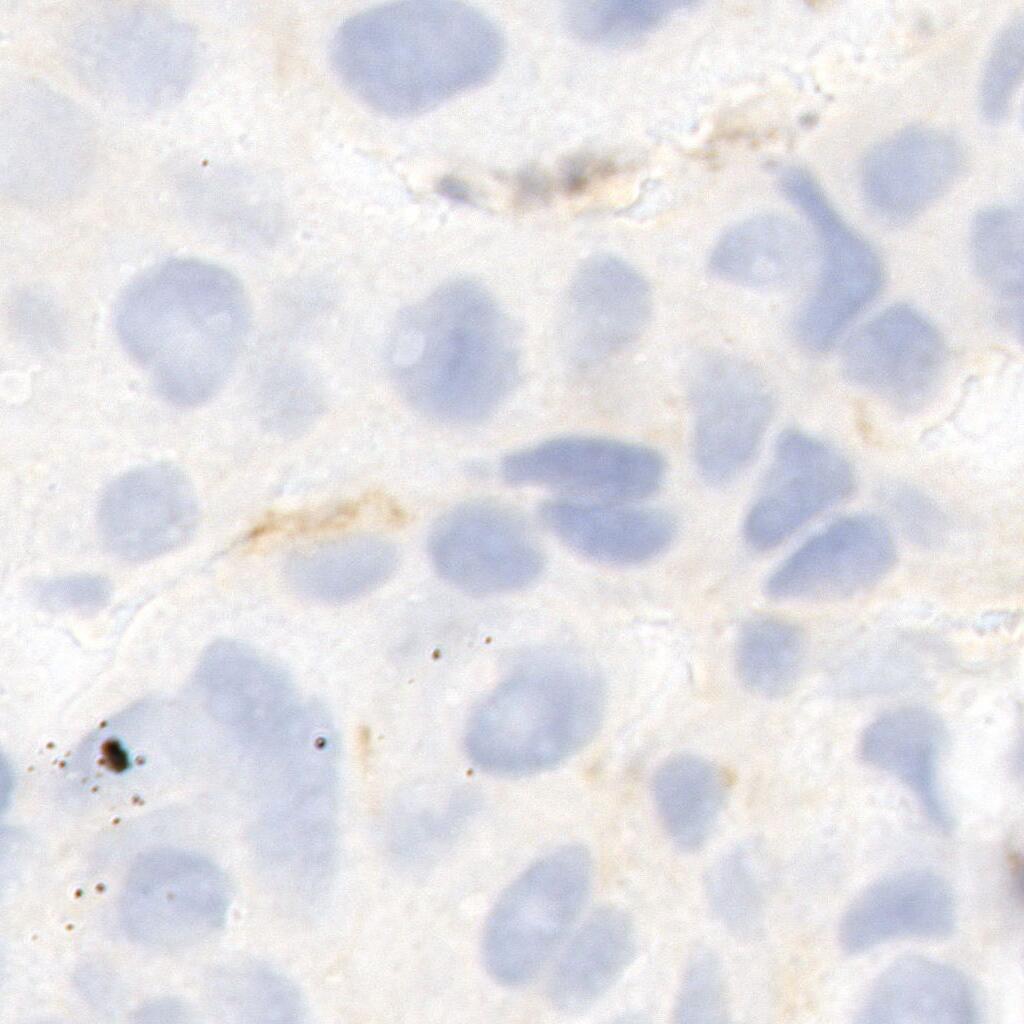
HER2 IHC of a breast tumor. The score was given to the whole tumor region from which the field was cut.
HER2 score of the region: 0 (negative).